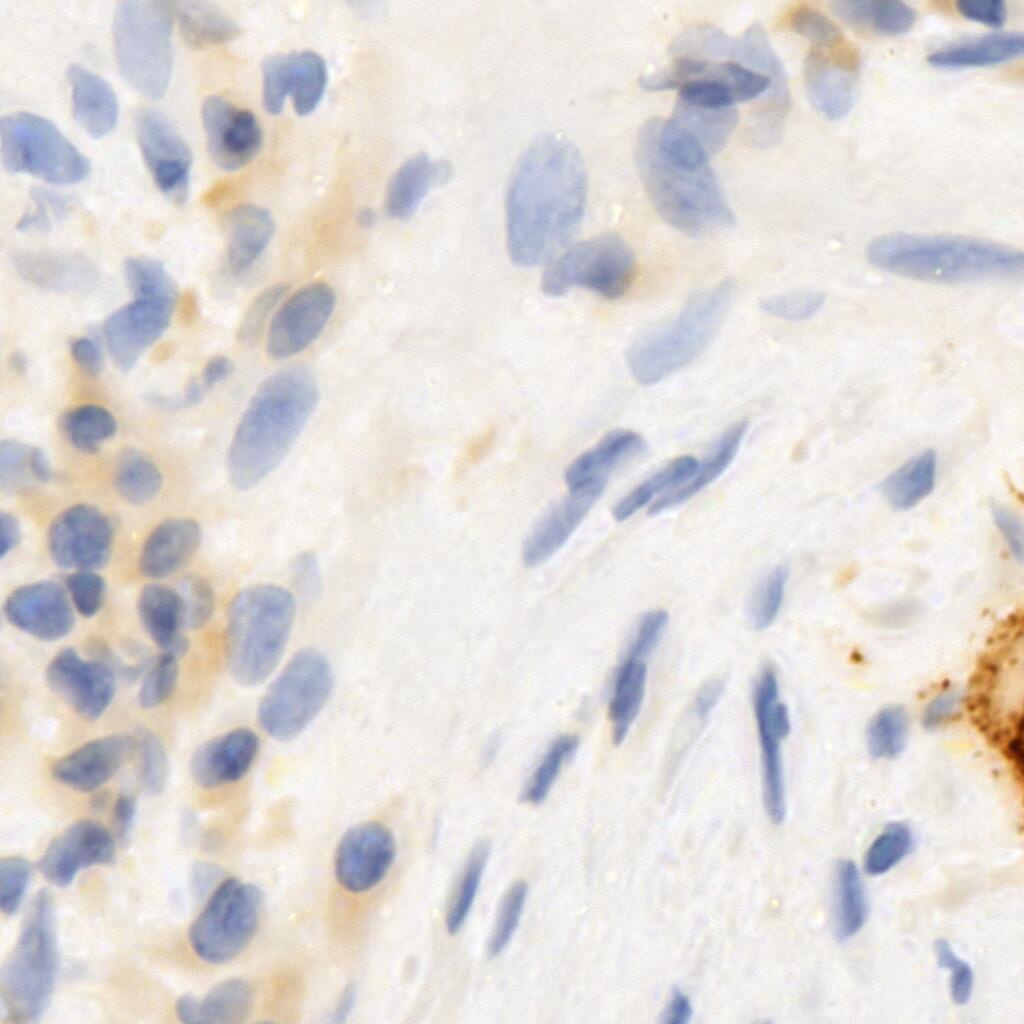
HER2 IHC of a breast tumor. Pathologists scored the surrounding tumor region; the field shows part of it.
{"region_her2_score": "1+", "interpretation": "negative"}